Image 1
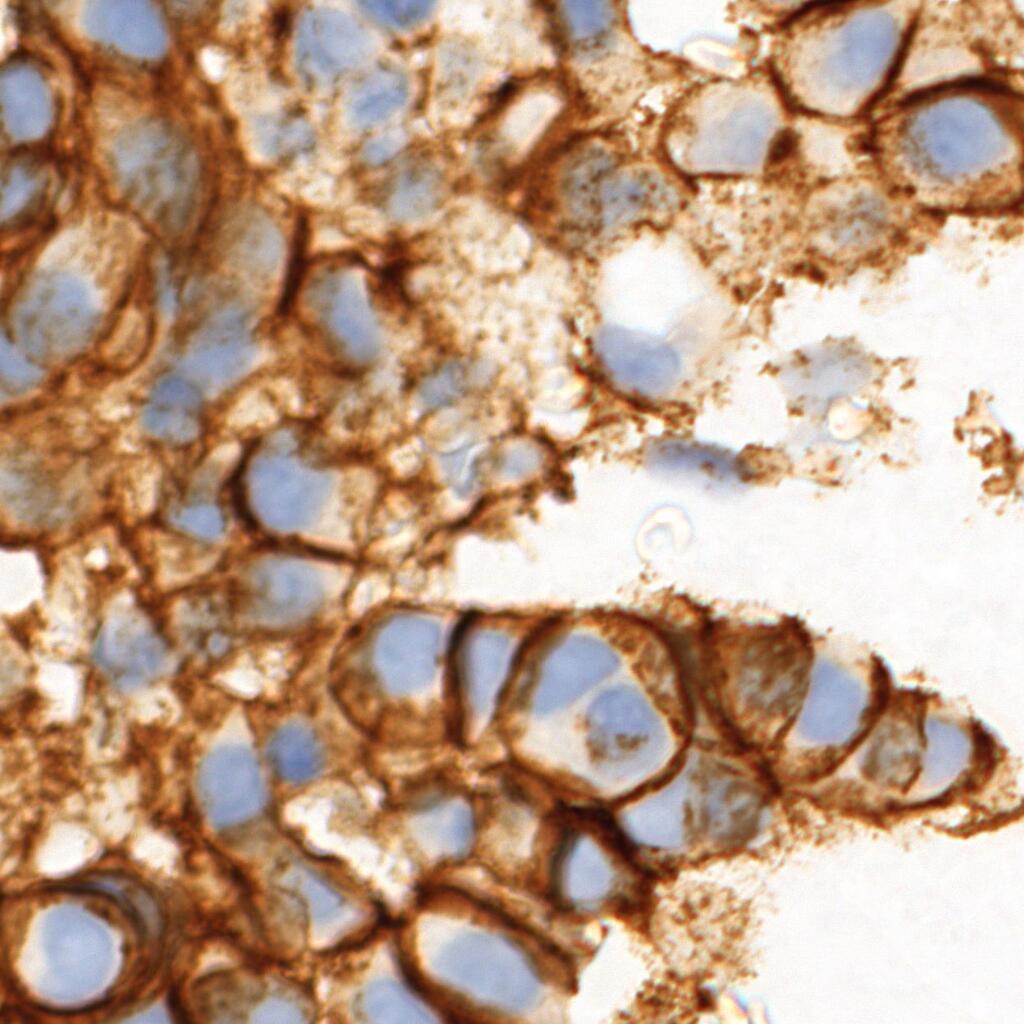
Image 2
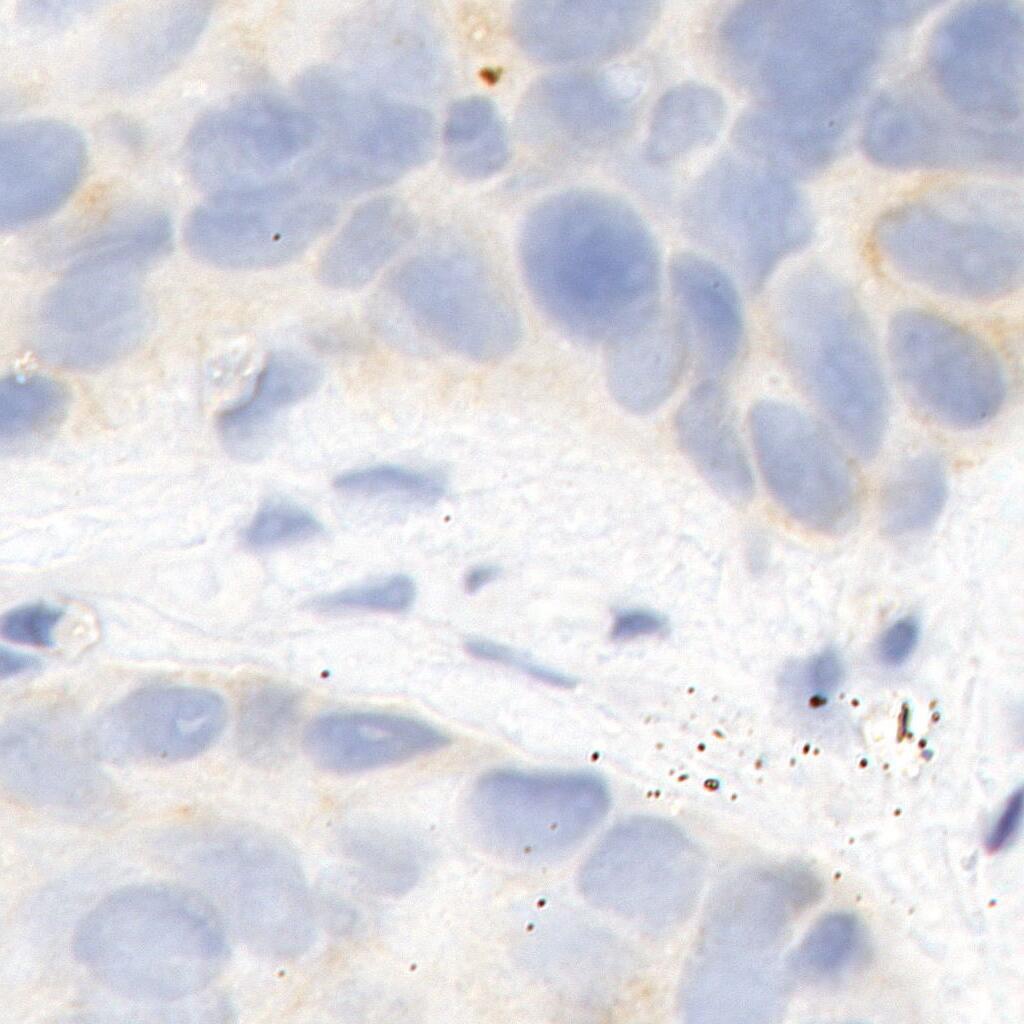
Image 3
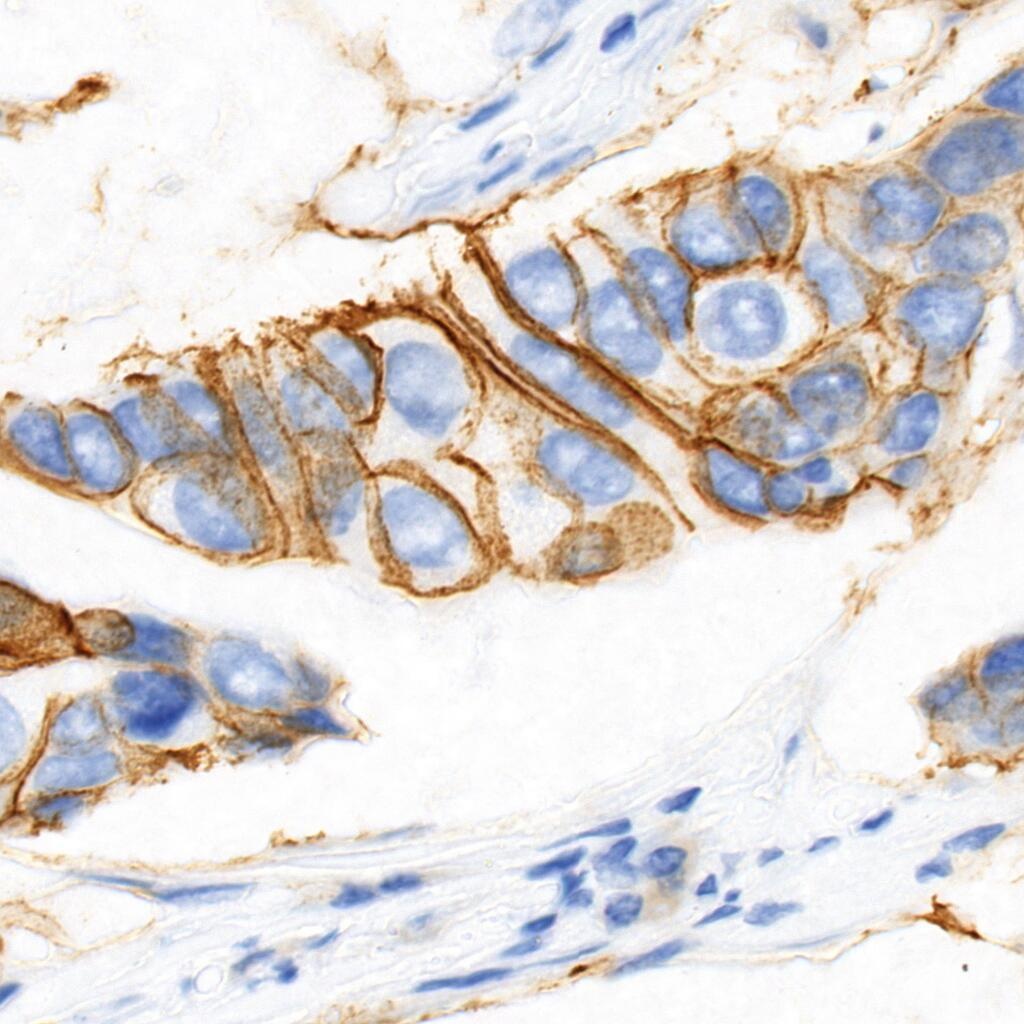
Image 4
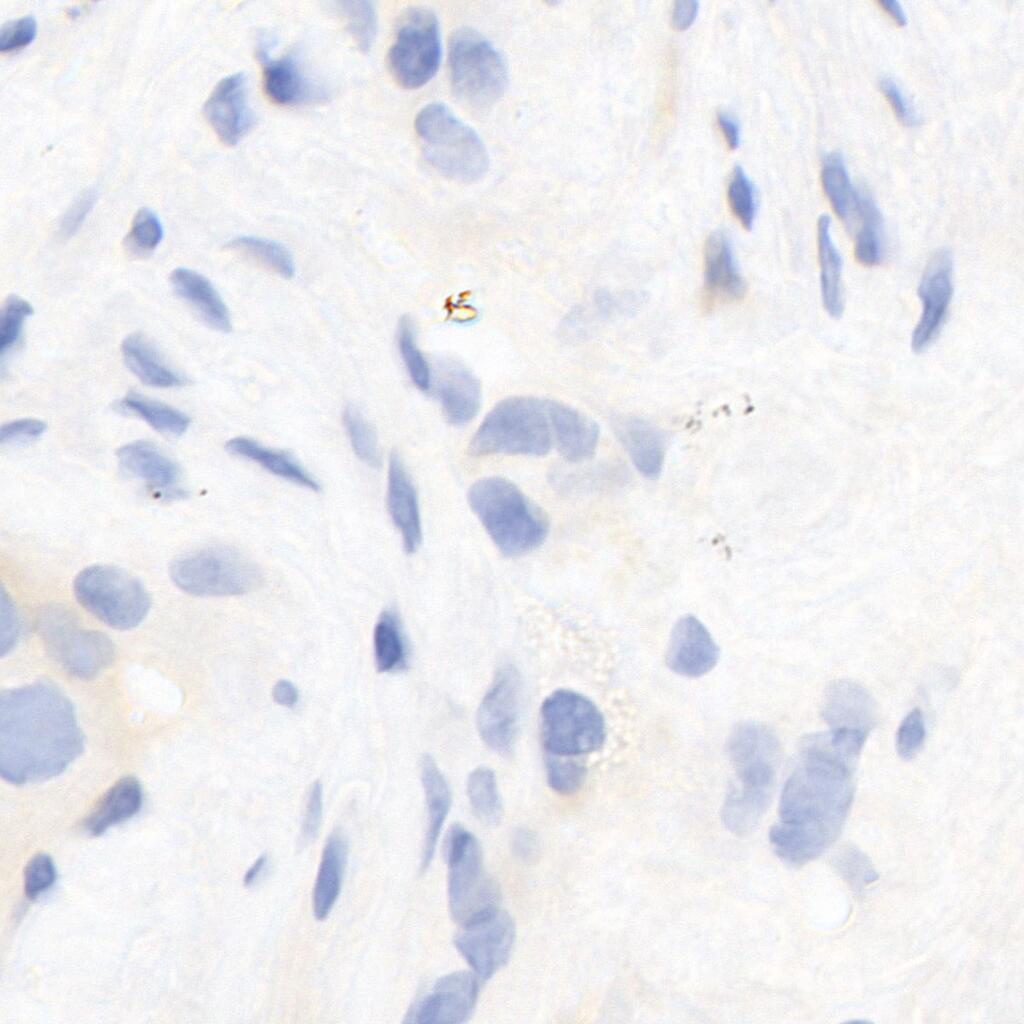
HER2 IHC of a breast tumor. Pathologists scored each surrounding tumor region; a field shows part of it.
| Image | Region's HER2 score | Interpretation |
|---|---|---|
| 1 | 3+ | positive |
| 2 | 0 | negative |
| 3 | 2+ | equivocal |
| 4 | 0 | negative |